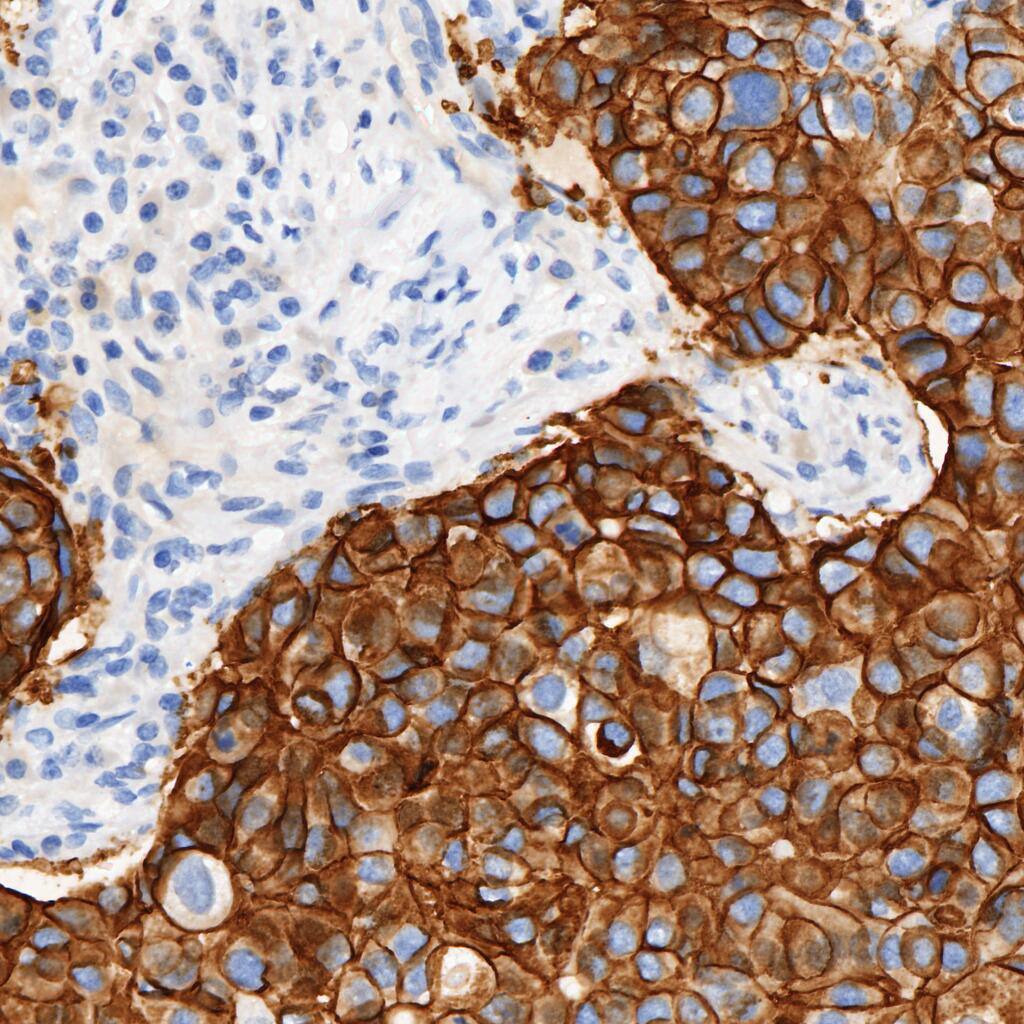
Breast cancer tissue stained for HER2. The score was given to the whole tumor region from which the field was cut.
Region's HER2 IHC score: 3+
Interpretation: positive